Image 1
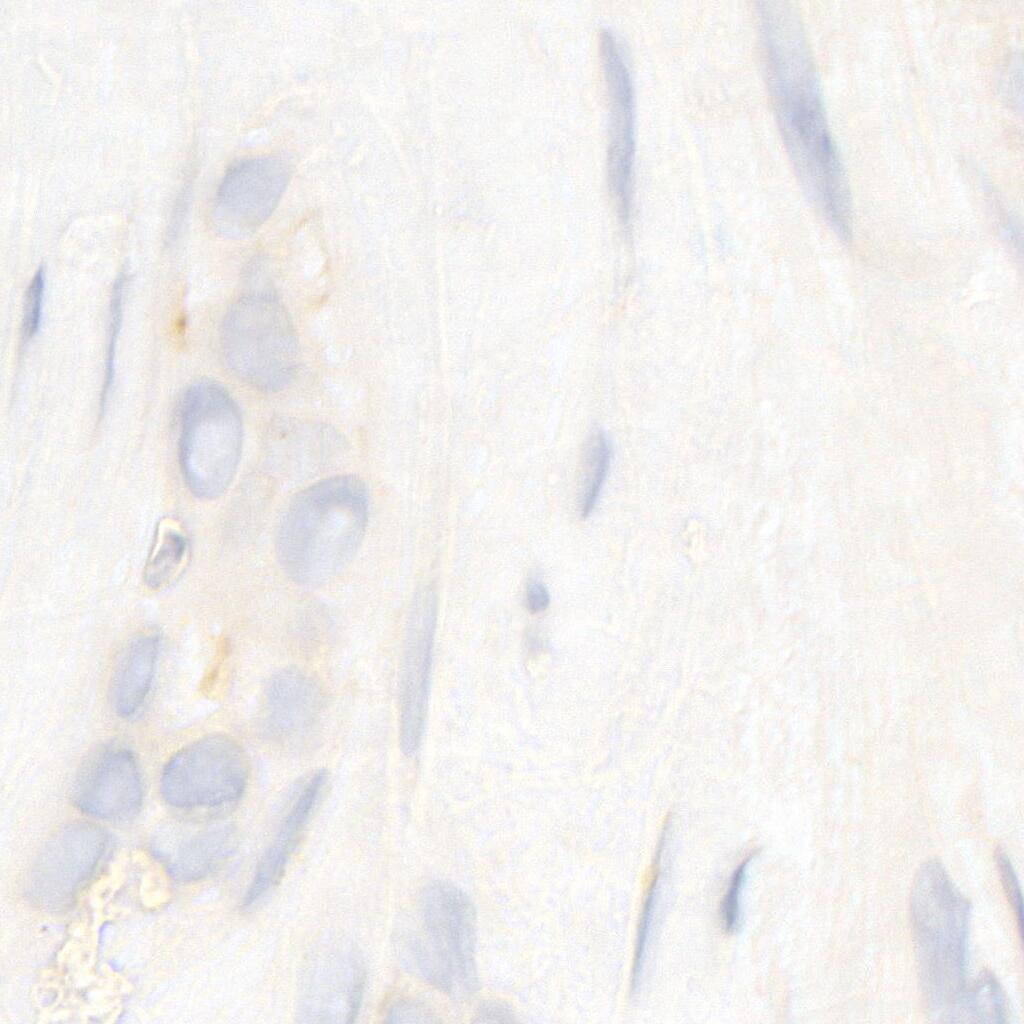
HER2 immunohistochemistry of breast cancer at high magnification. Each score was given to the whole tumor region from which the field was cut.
{"region_her2_score": "0", "interpretation": "negative"}
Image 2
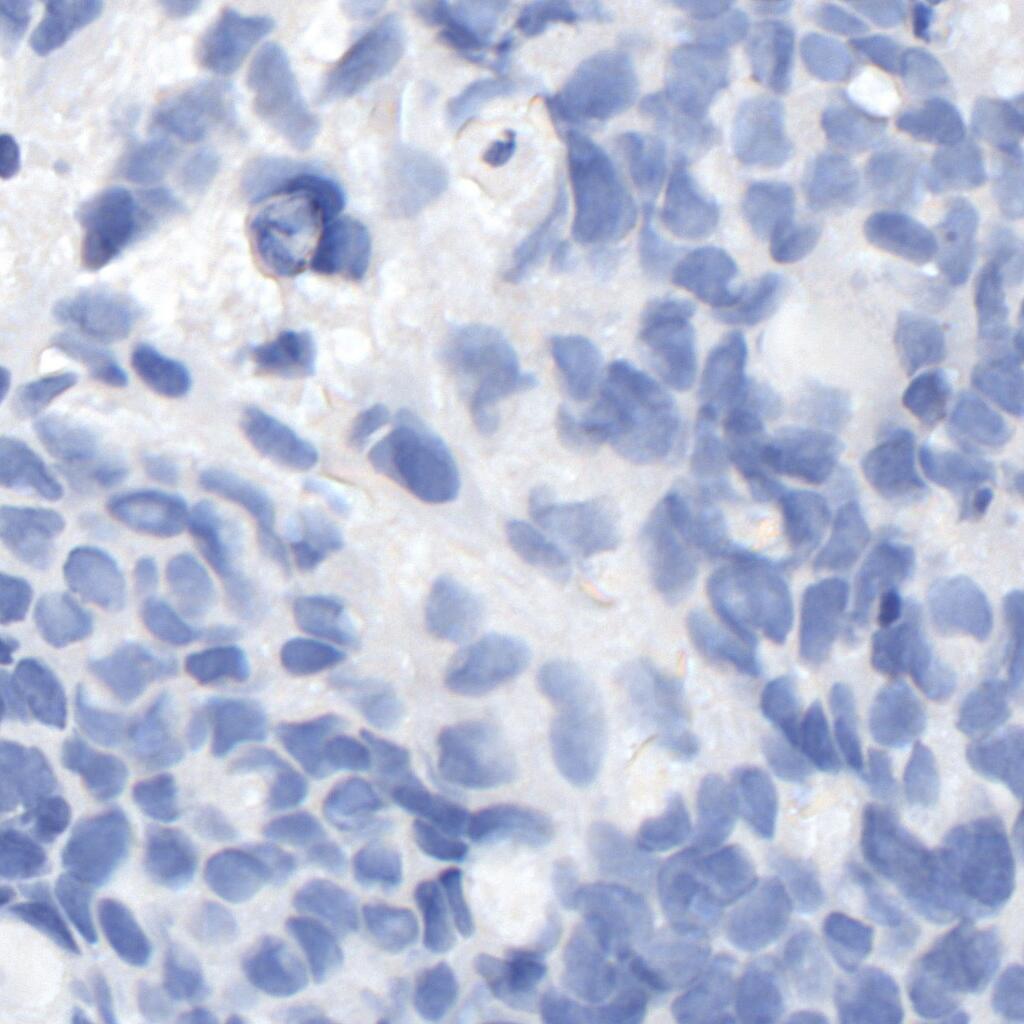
{"region_her2_ihc_score": "0", "interpretation": "negative"}
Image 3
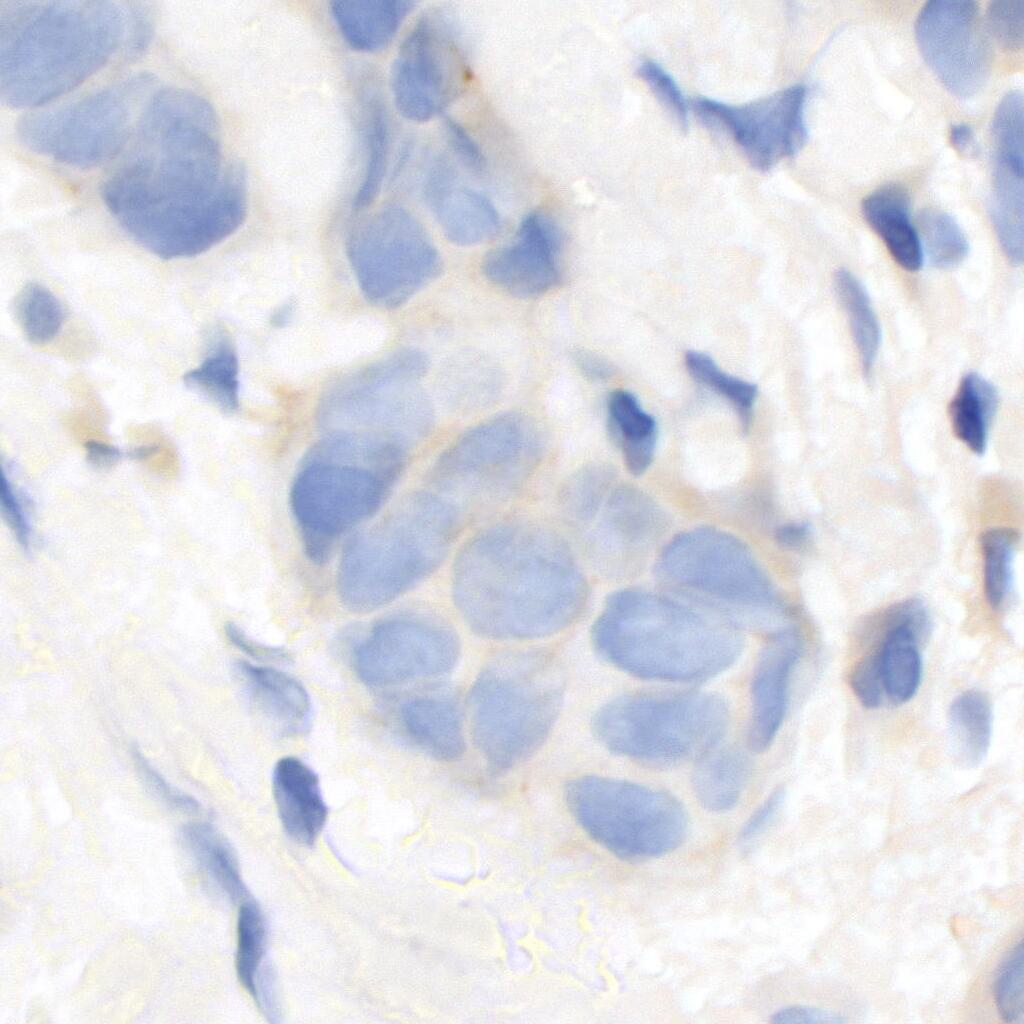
{"region_her2_ihc_score": "1+", "interpretation": "negative"}